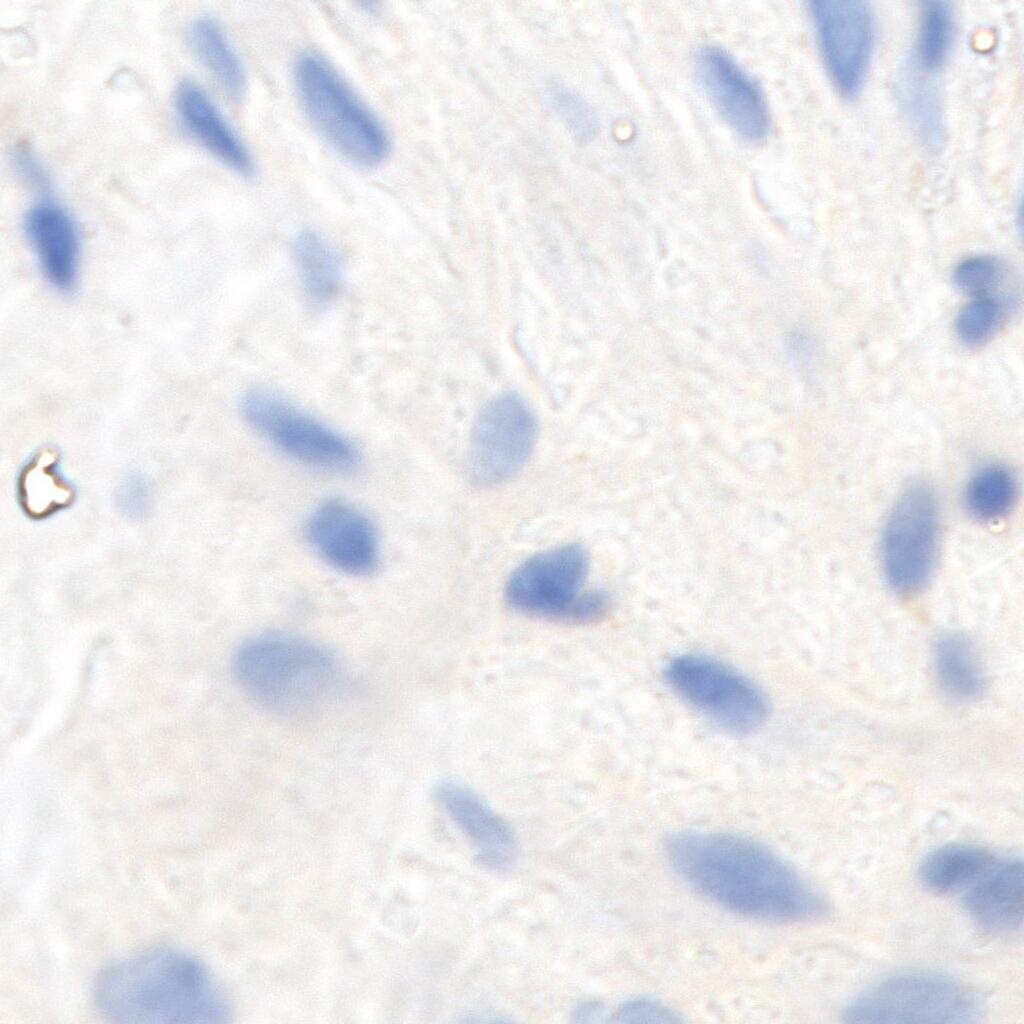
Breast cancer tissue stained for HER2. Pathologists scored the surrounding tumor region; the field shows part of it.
{"region_her2_ihc_score": "0", "interpretation": "negative"}